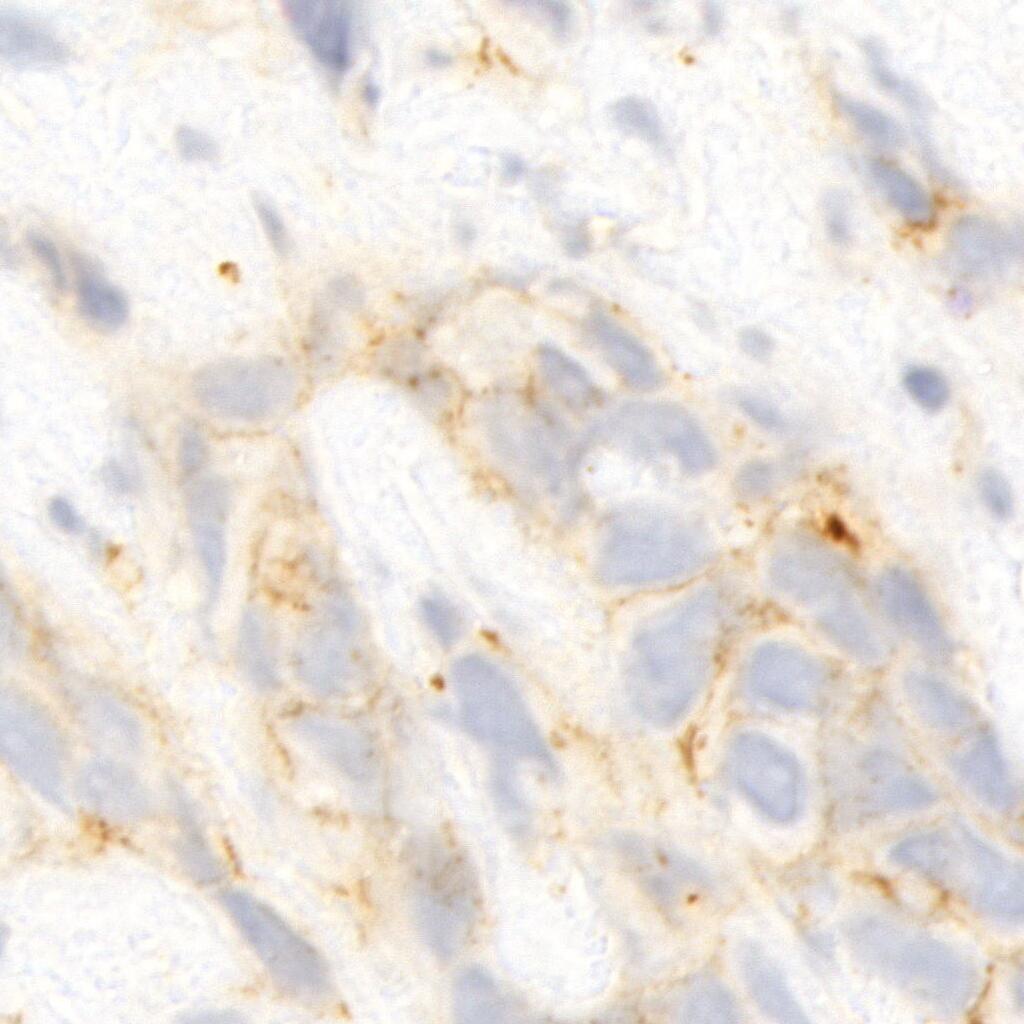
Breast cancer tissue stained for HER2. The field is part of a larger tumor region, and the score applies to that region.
Region's HER2 IHC score: 1+, negative. This score means faint or weak, incomplete membrane staining.